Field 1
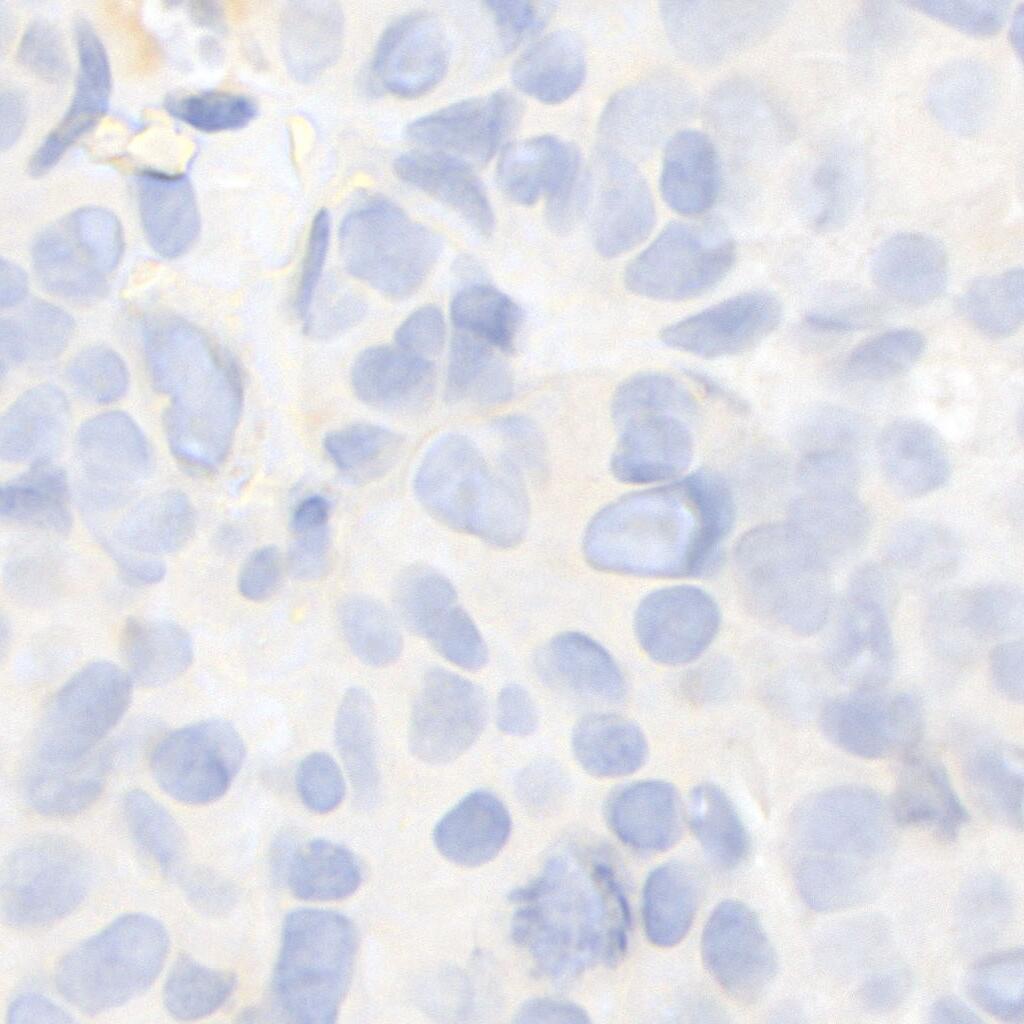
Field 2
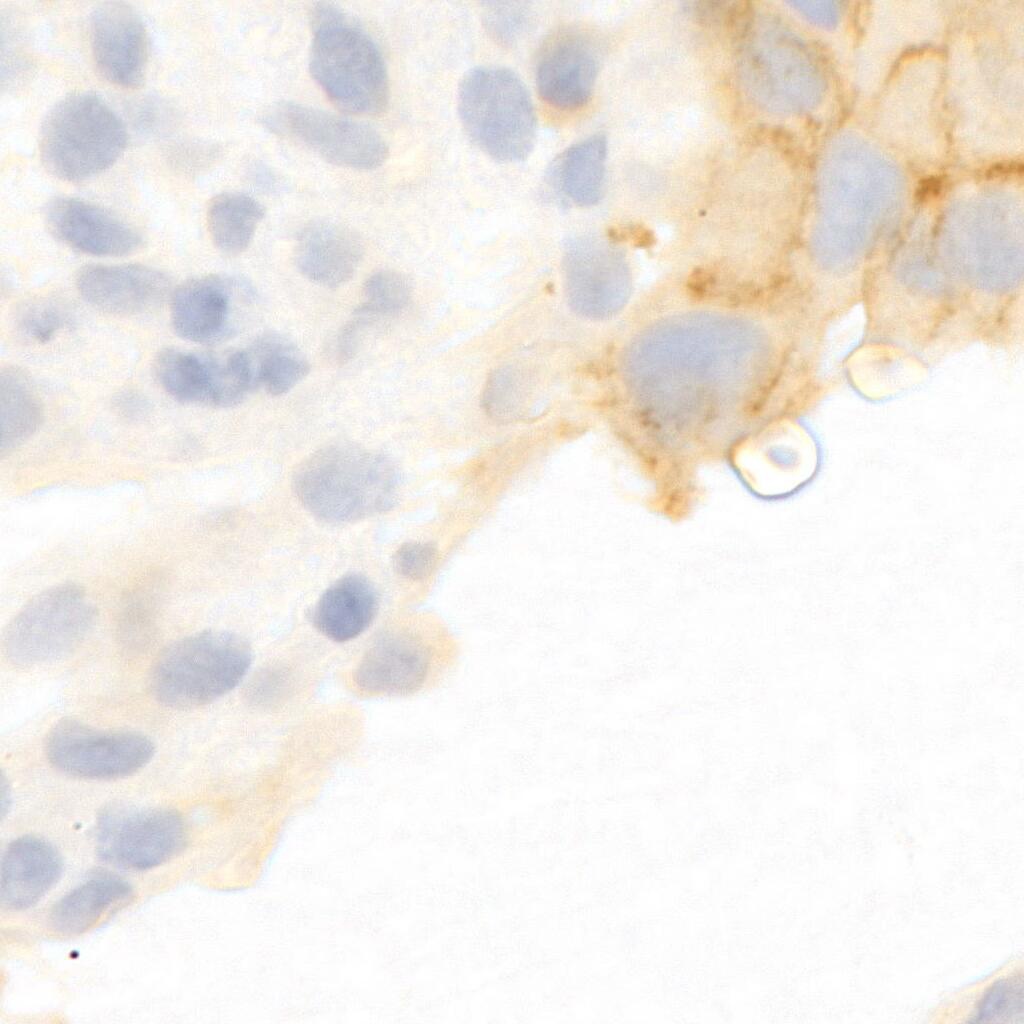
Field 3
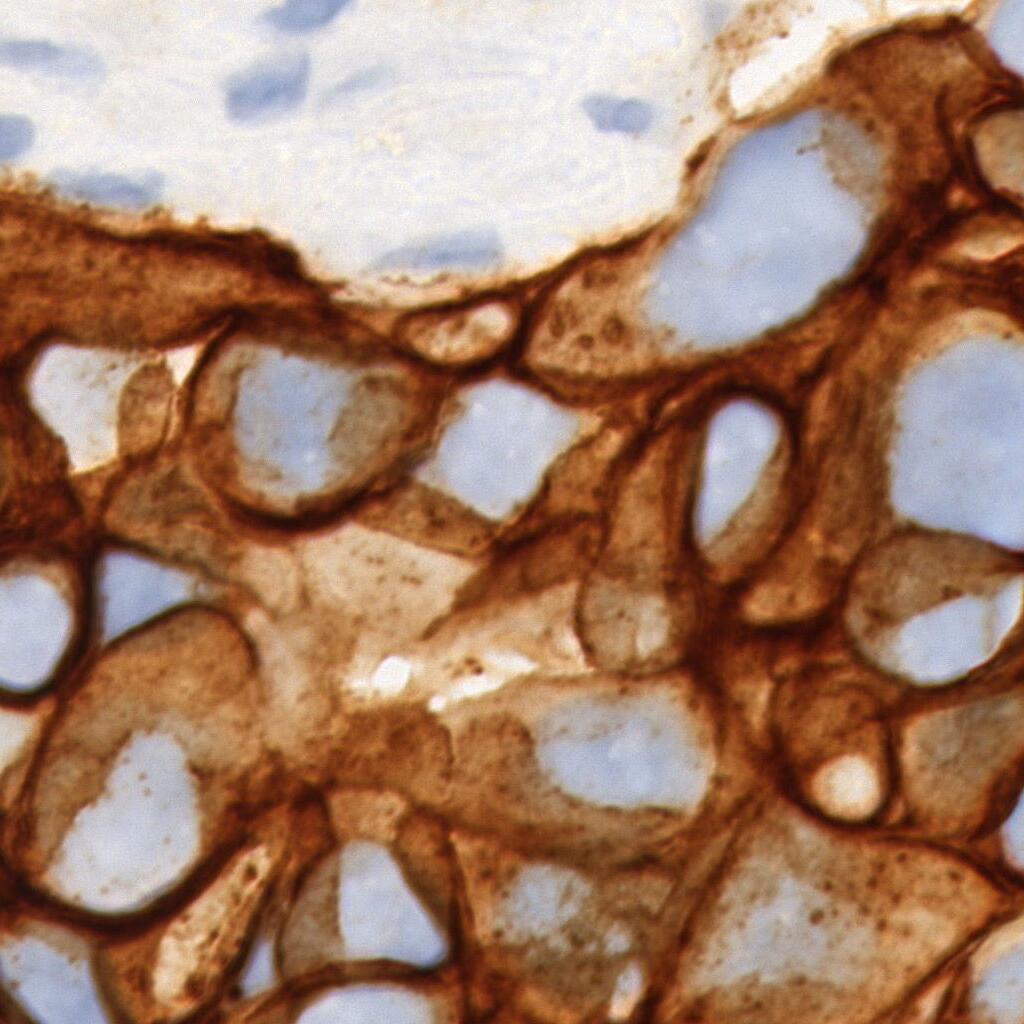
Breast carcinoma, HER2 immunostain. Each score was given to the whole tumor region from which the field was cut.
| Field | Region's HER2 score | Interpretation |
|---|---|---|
| 1 | 0 | negative |
| 2 | 1+ | negative |
| 3 | 3+ | positive |